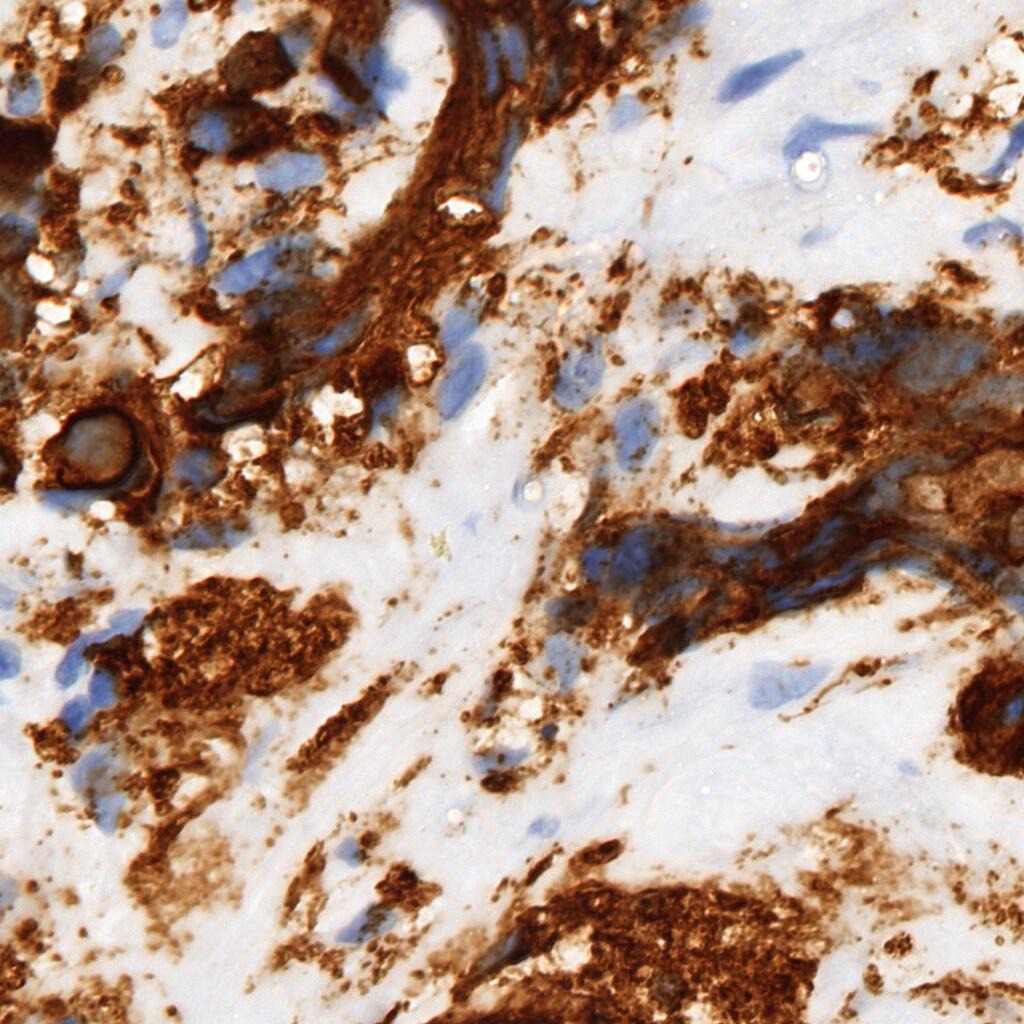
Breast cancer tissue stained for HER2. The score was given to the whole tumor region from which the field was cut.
The region scores 3+, which is positive.